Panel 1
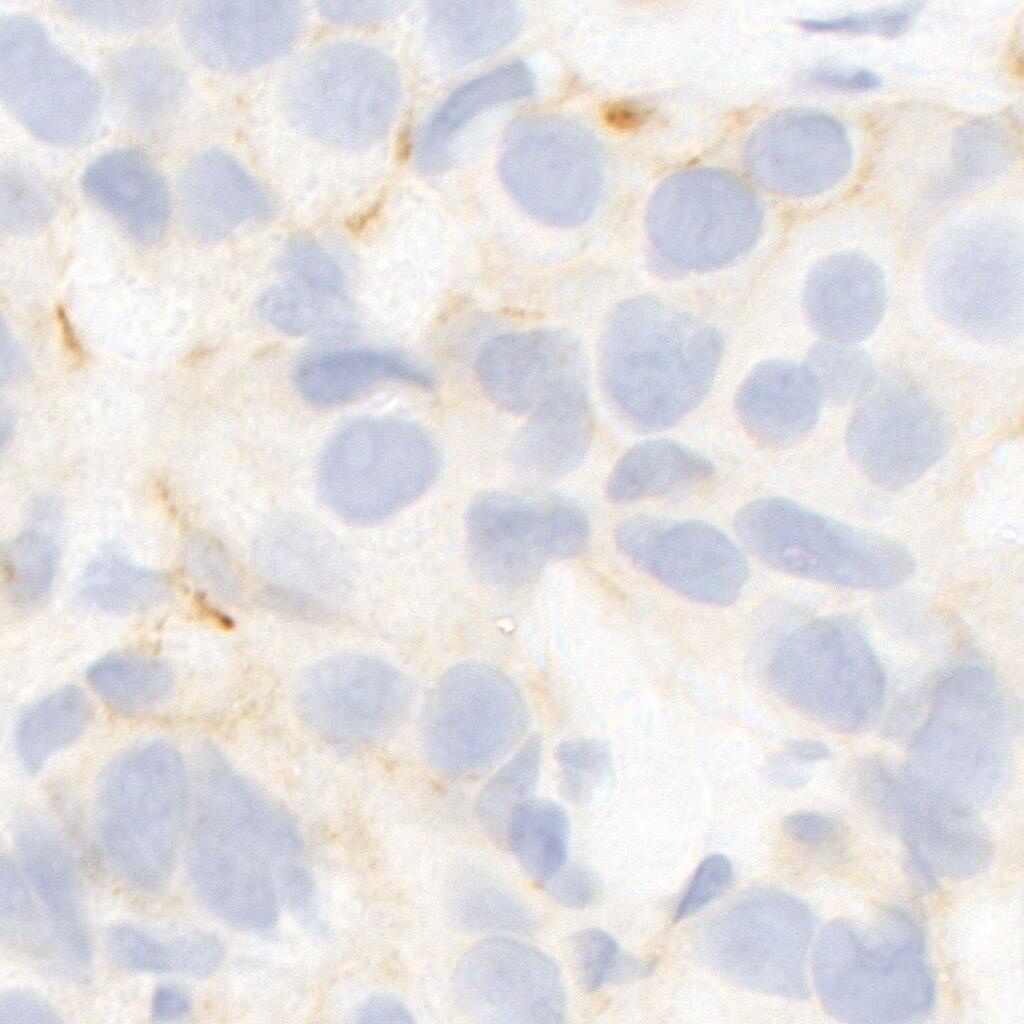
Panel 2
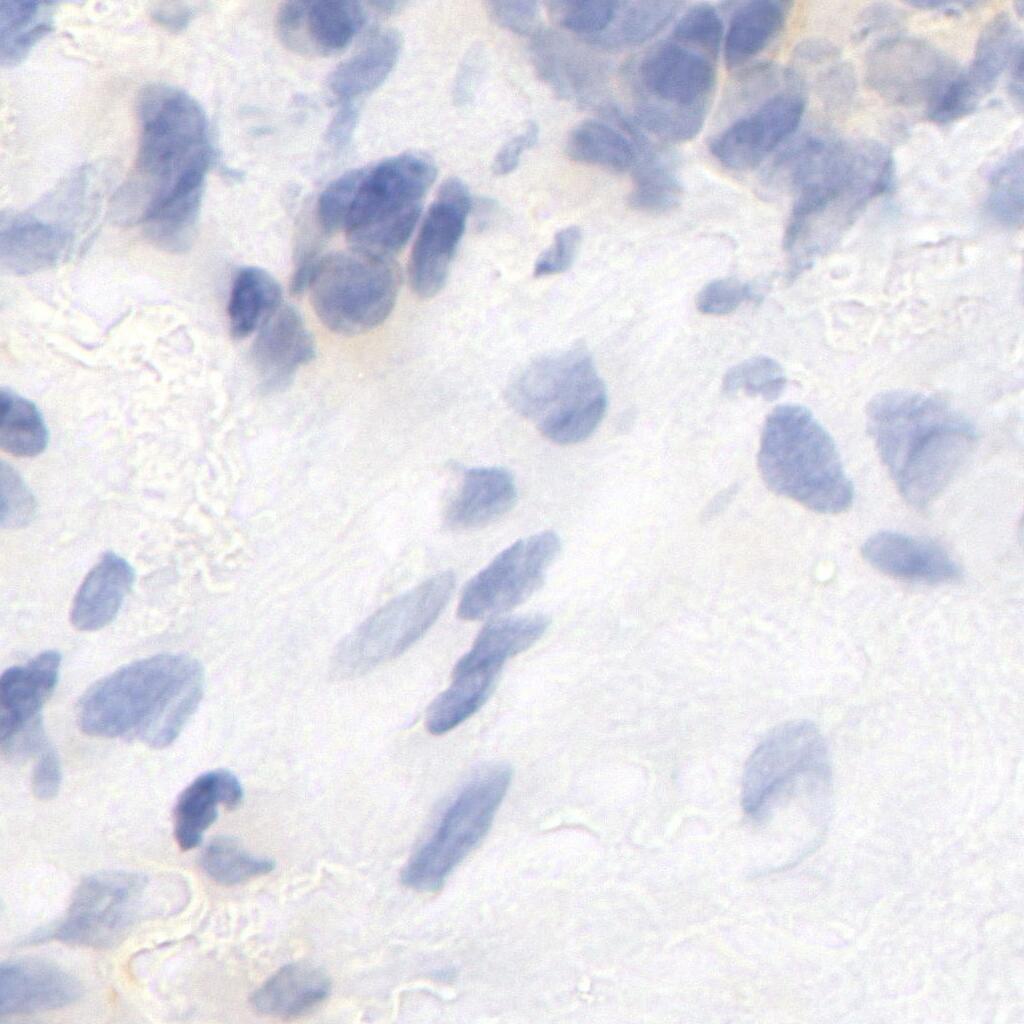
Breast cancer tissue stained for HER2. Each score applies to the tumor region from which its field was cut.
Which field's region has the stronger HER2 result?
The region of Panel 1 (1+) scores higher than the region of Panel 2 (0).
Panel 1: negative.
Panel 2: negative.